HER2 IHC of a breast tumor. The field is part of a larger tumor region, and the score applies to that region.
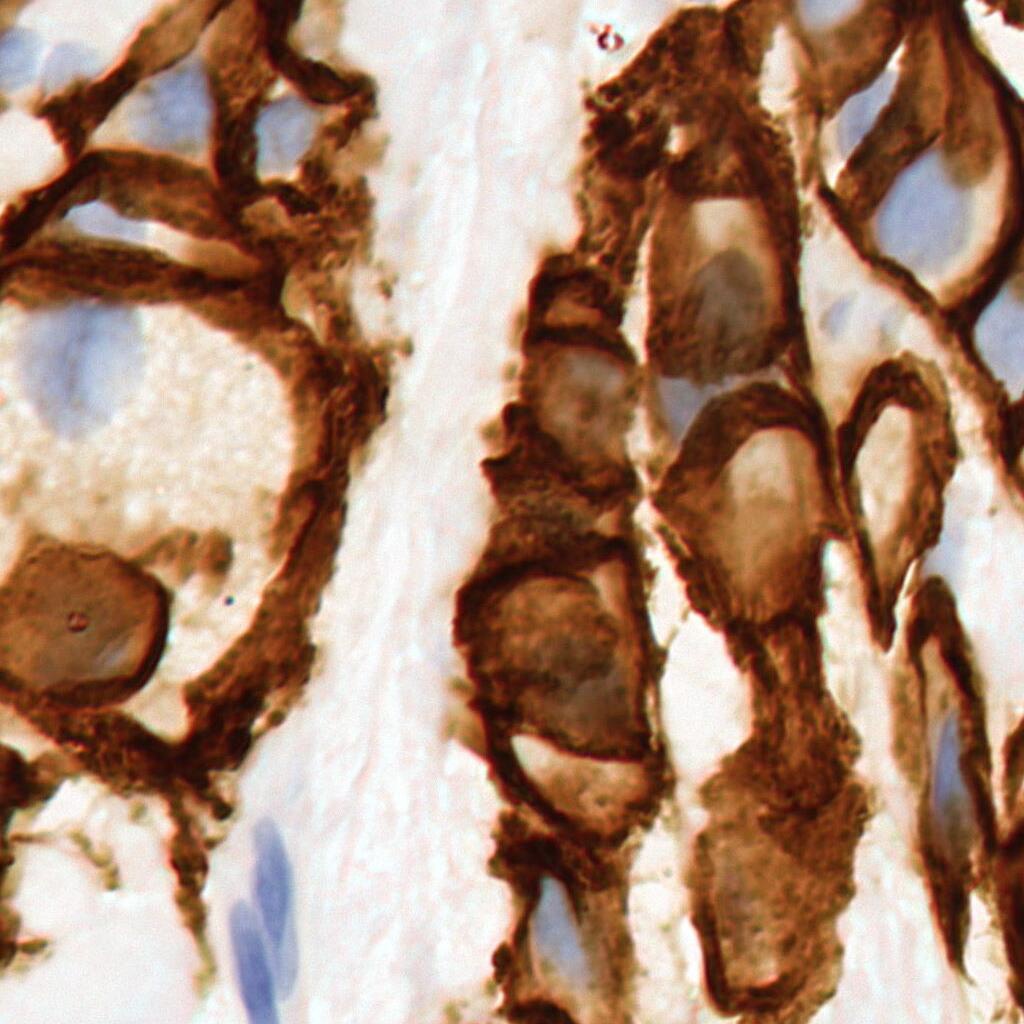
IHC score of the tumor region: 3+ (positive). A patient's HER2 score is read over the whole tumor, not one field.